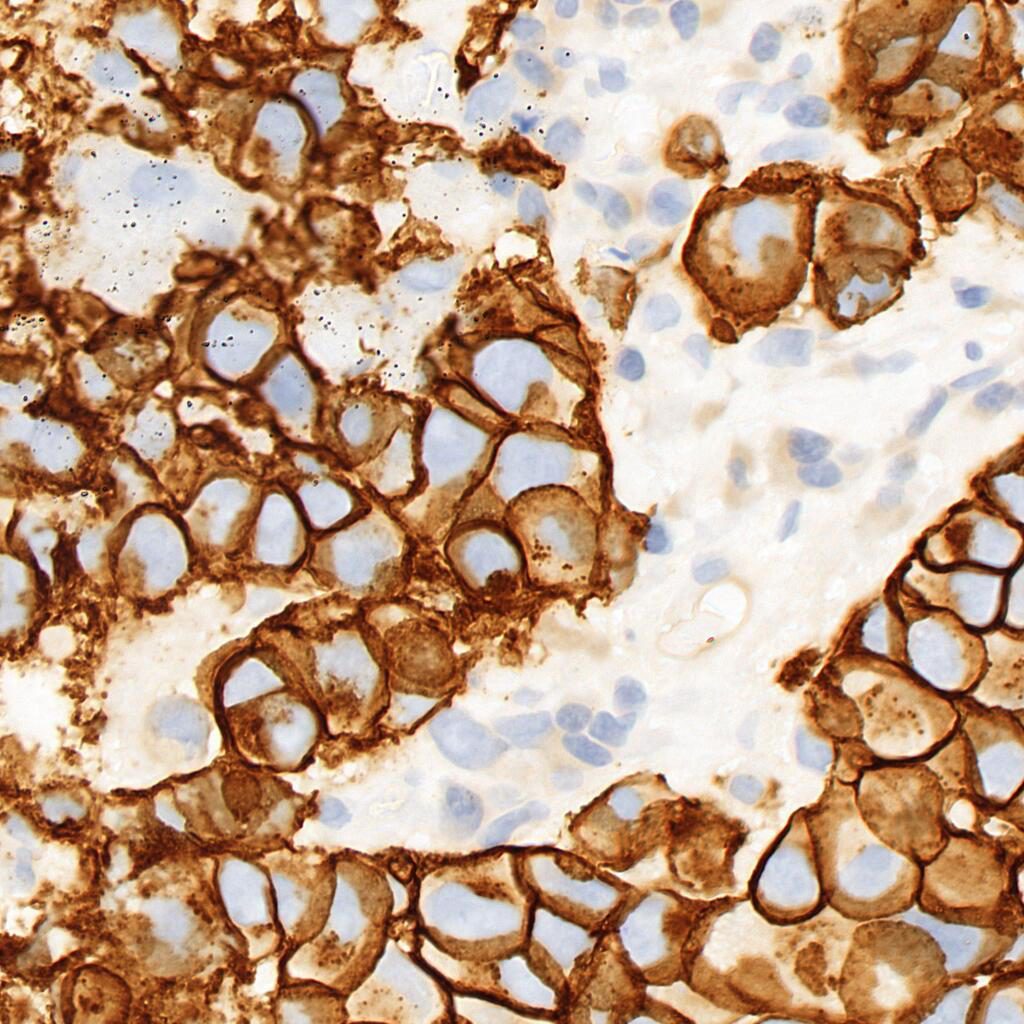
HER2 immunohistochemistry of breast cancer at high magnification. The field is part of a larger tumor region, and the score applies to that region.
HER2 score of the region: 3+
Interpretation: positive